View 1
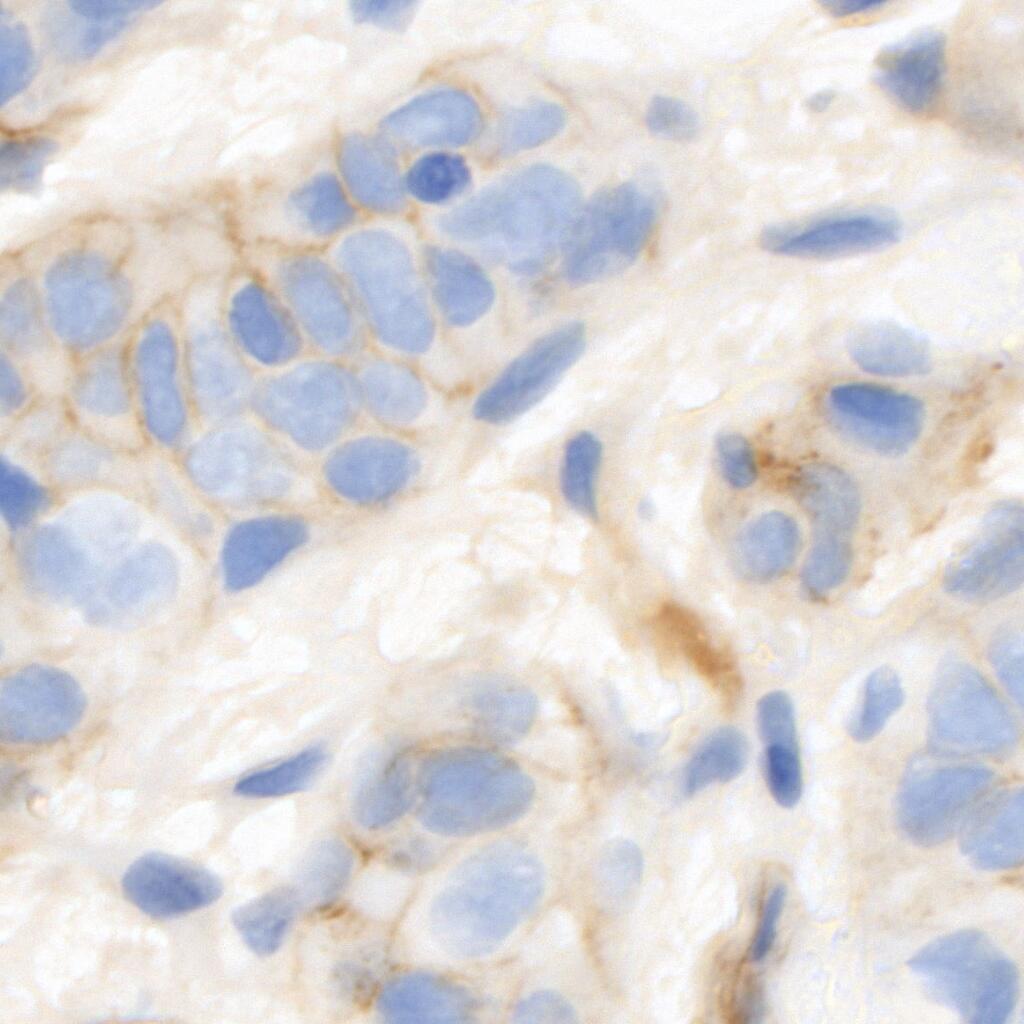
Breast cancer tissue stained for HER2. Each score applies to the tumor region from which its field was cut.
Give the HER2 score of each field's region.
The region scores 1+, which is negative.
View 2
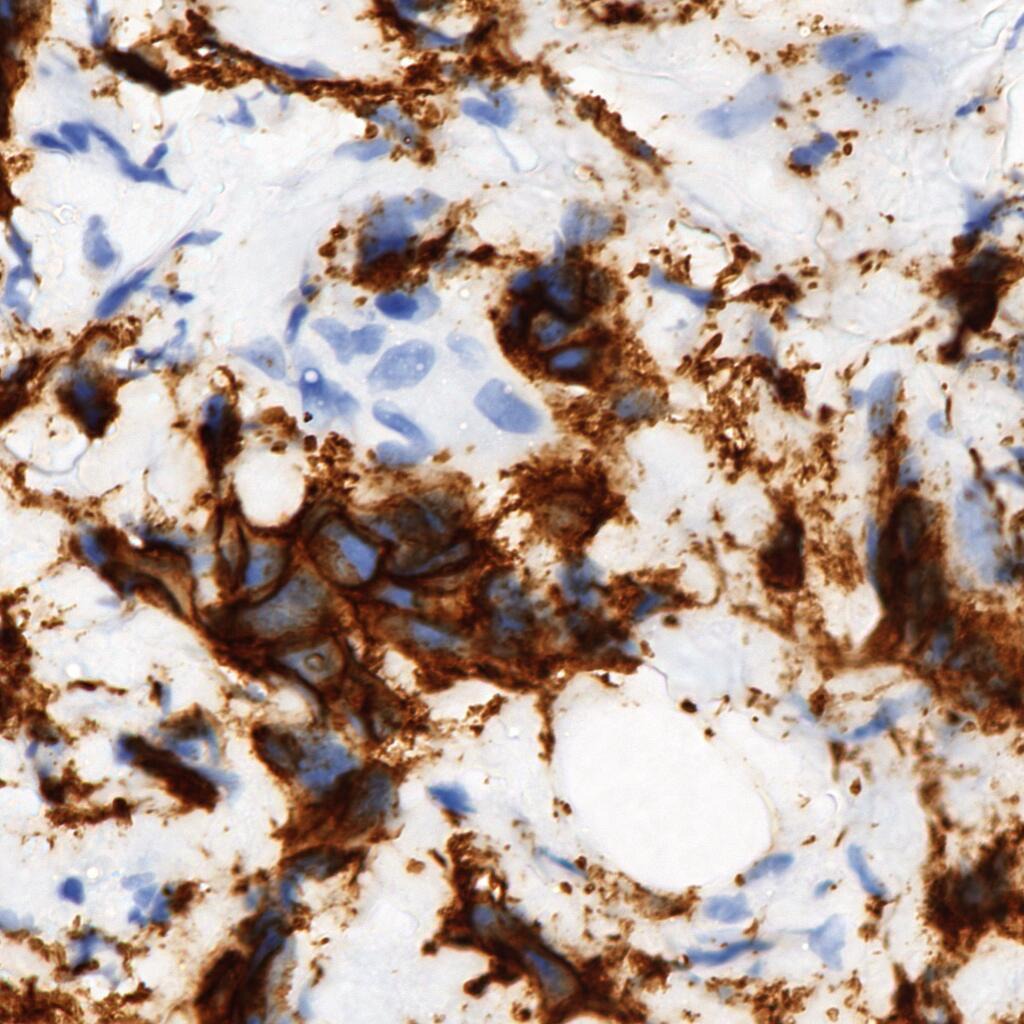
The region is positive for HER2 by immunohistochemistry (score 3+).
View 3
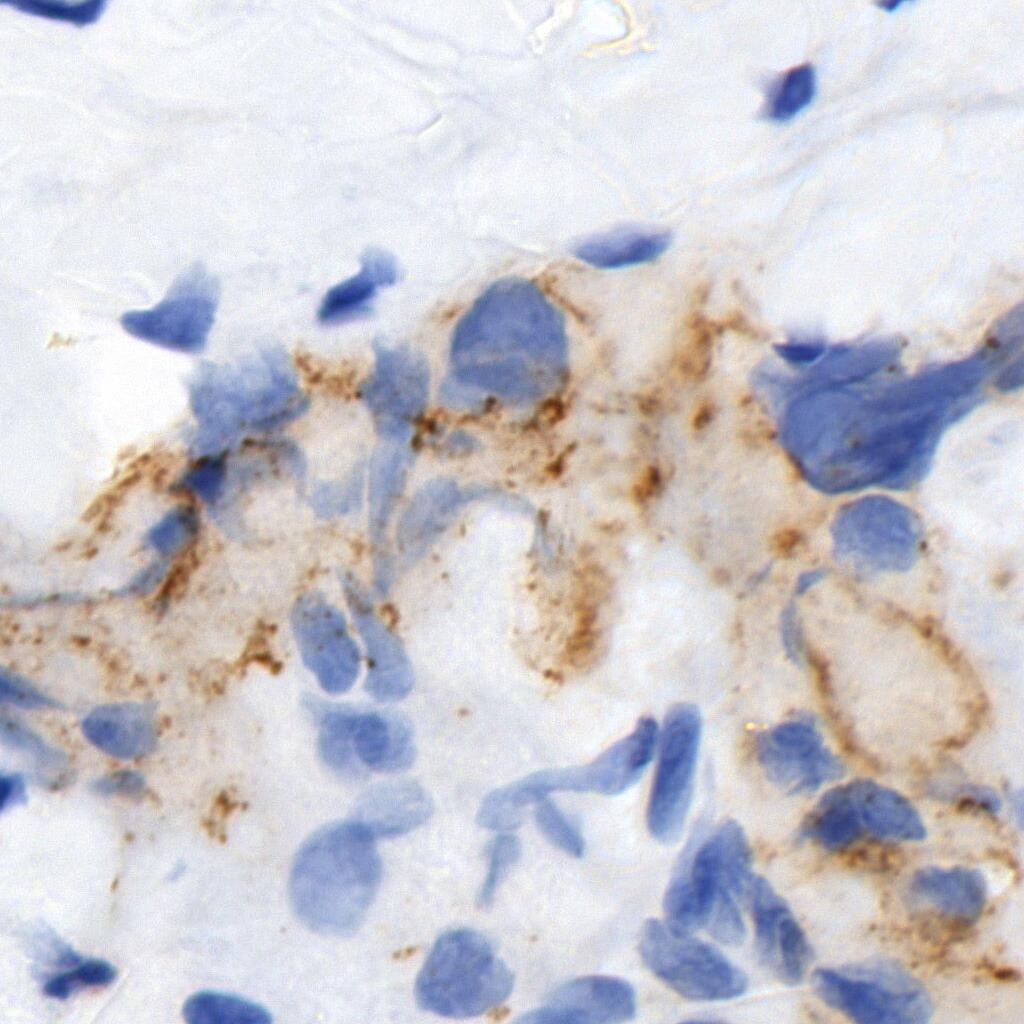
IHC score of the tumor region: 2+ (equivocal).